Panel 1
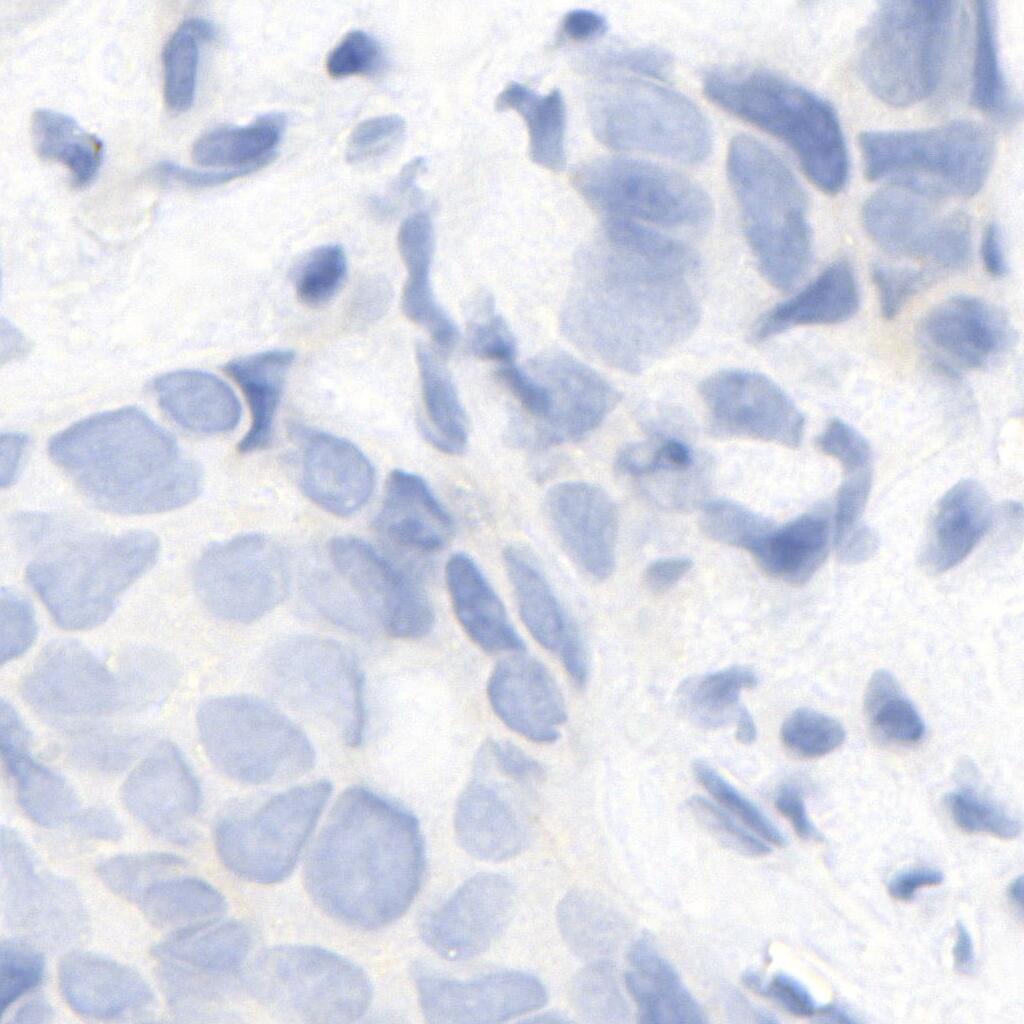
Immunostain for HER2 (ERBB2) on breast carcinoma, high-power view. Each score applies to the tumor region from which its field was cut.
{"region_her2_score": "0", "interpretation": "negative"}
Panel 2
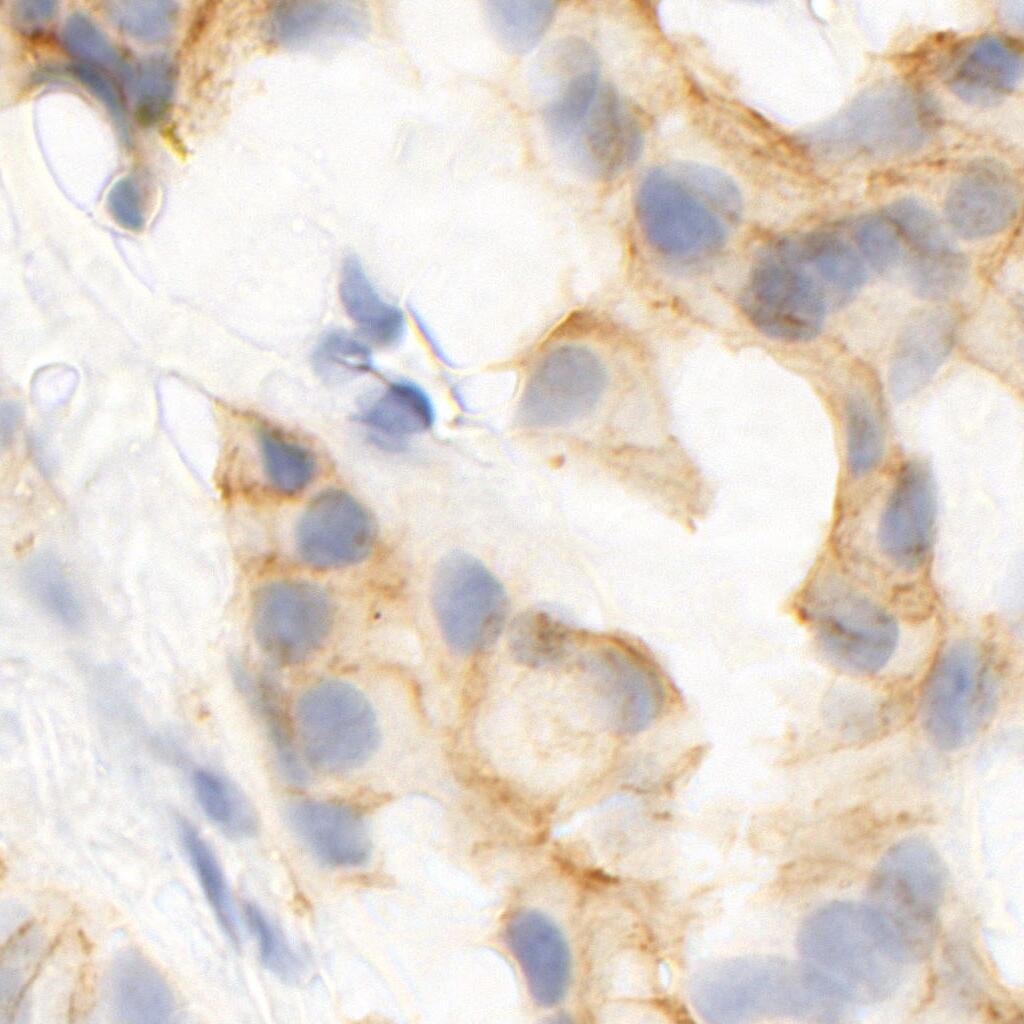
{"region_her2_score": "1+", "interpretation": "negative"}
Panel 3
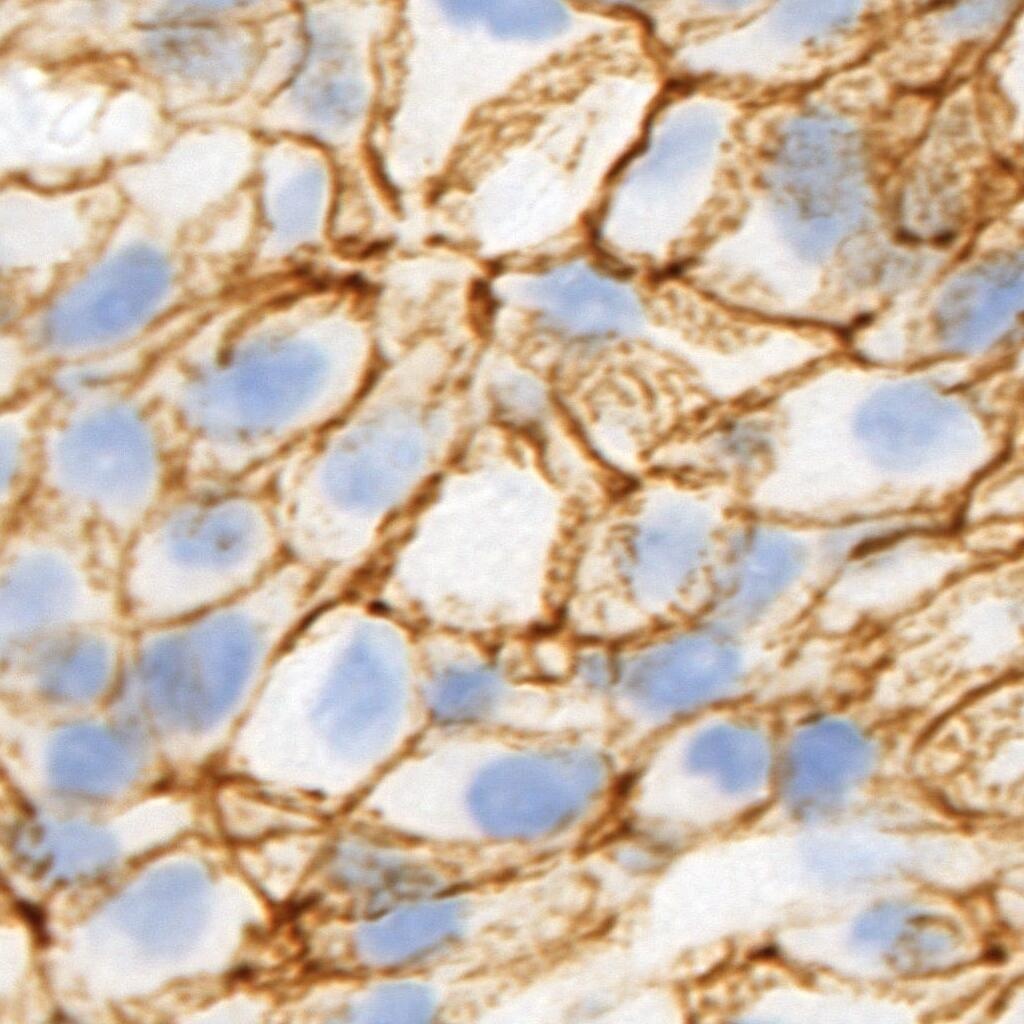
{"region_her2_ihc_score": "2+", "interpretation": "equivocal"}